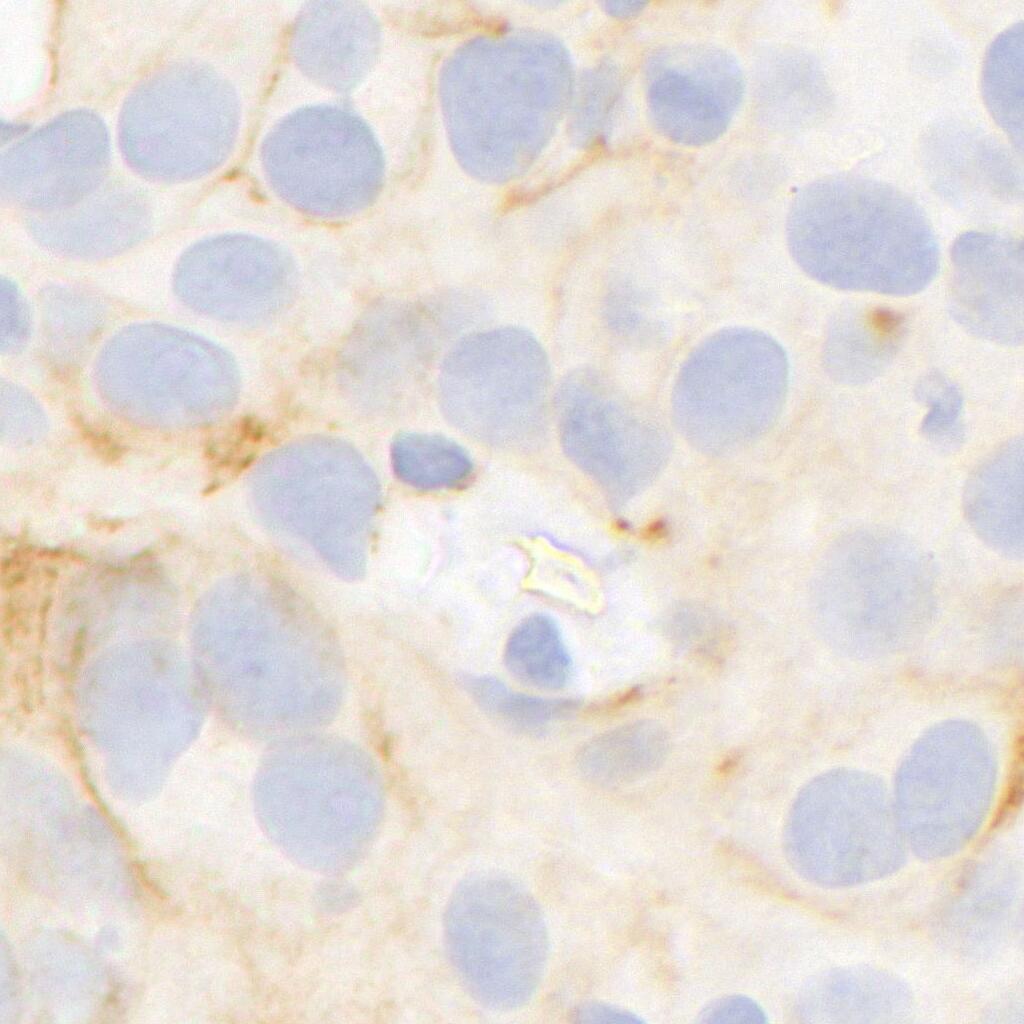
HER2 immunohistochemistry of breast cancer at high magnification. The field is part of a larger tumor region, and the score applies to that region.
Region's HER2 IHC score: 1+ (negative).